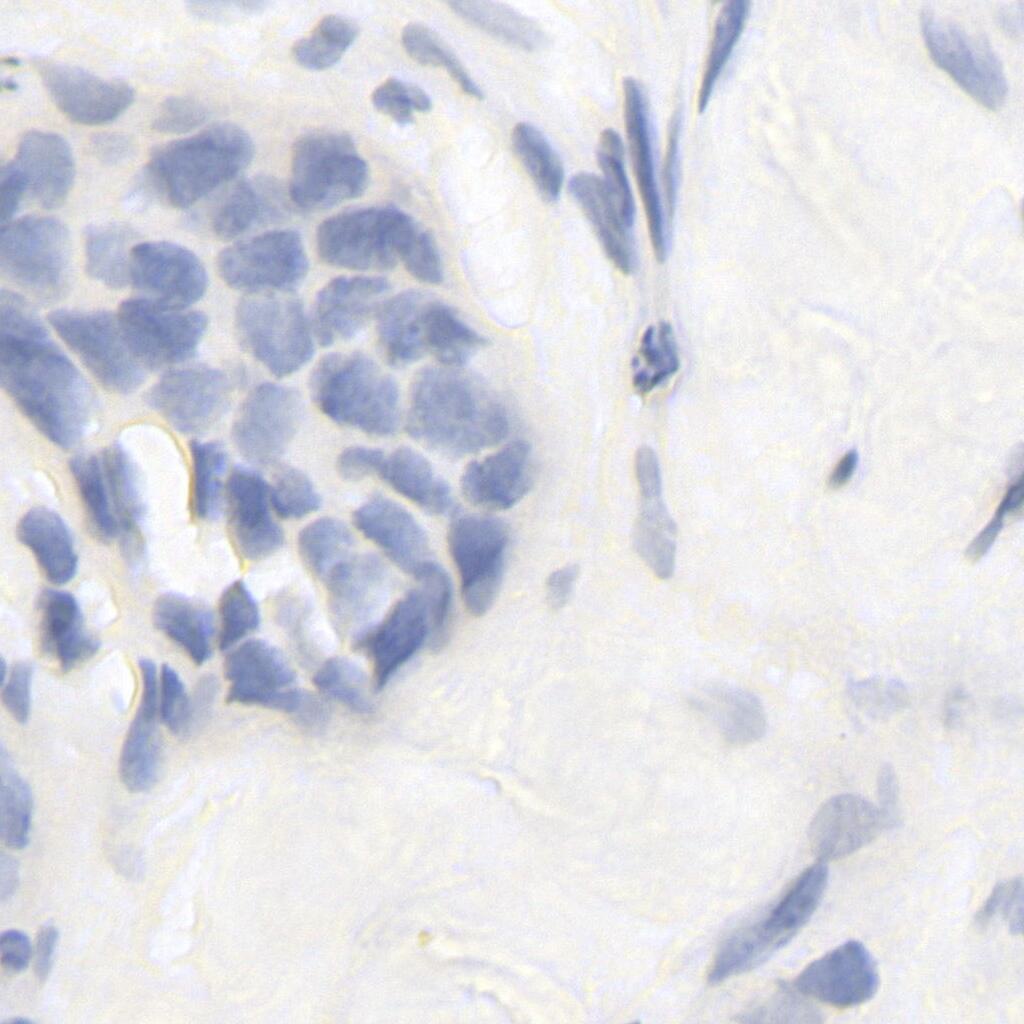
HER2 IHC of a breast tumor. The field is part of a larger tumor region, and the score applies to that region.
{"region_her2_ihc_score": "0", "interpretation": "negative"}